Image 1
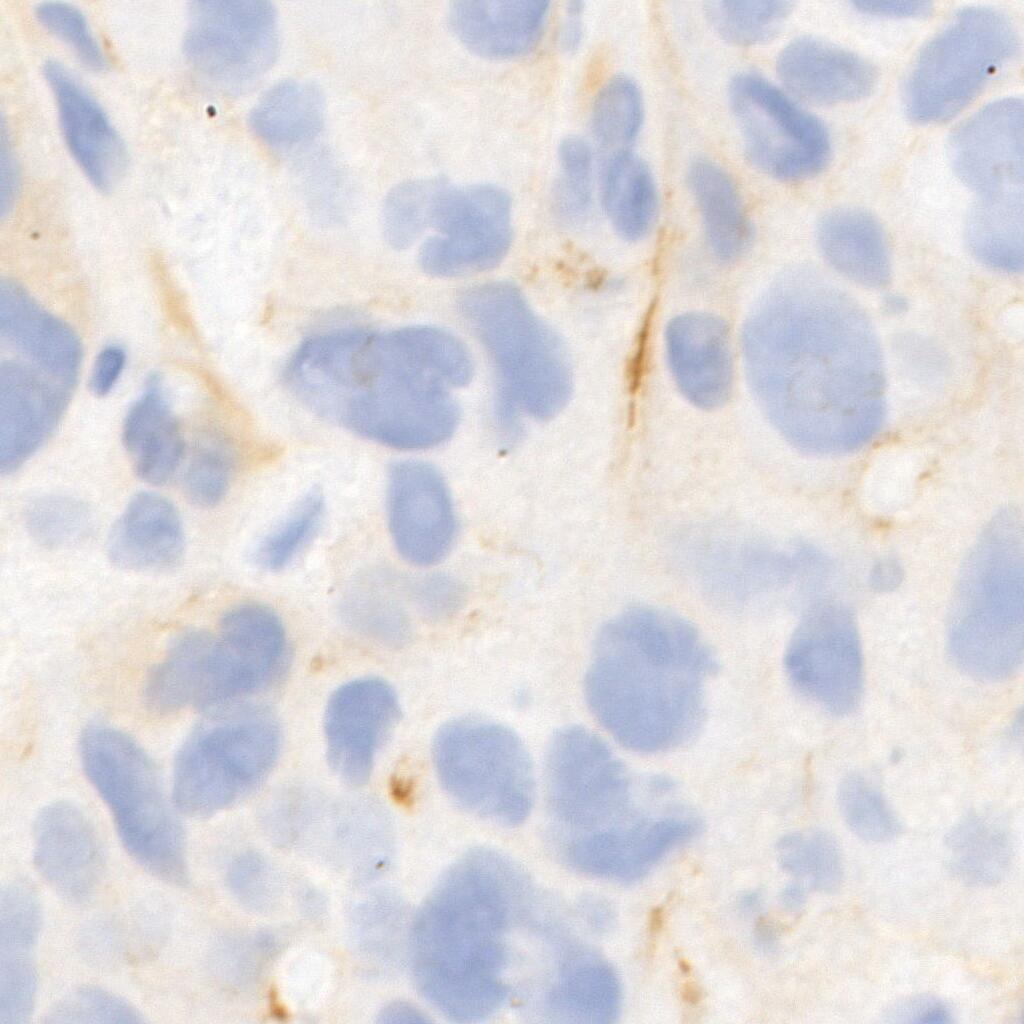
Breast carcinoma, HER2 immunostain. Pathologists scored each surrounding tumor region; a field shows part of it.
The region scores 1+, which is negative. One field does not decide a patient's score, which is read over all tumor cells in the specimen.
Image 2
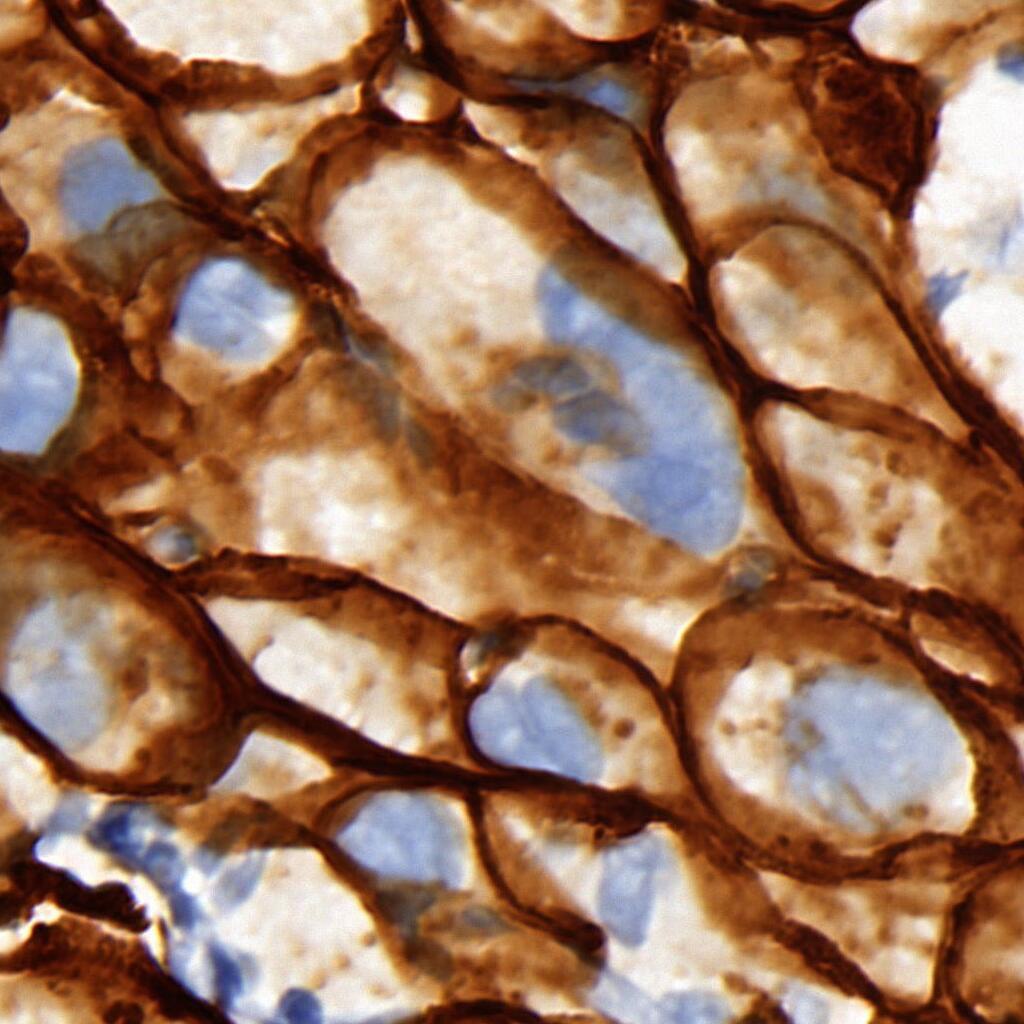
HER2 score of the region: 3+ (positive).
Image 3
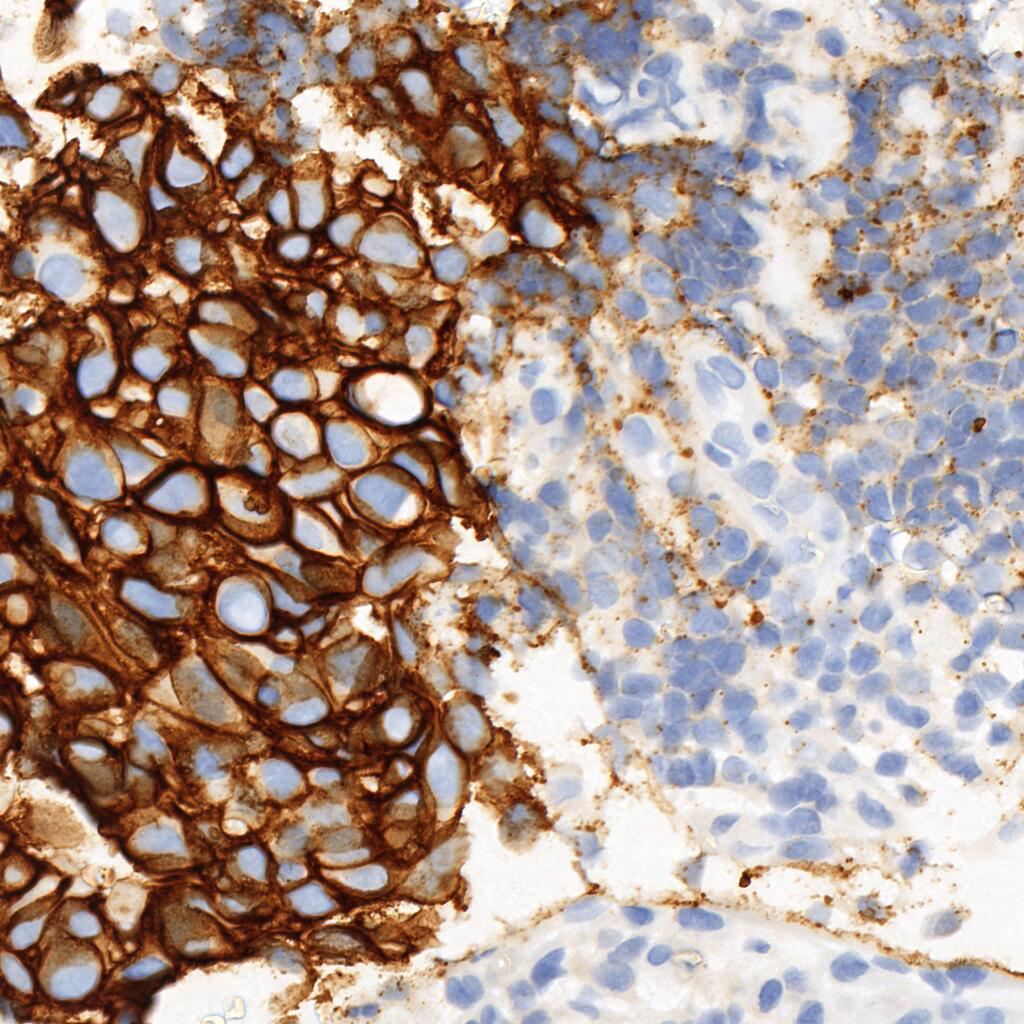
HER2 score of the region: 3+, positive.